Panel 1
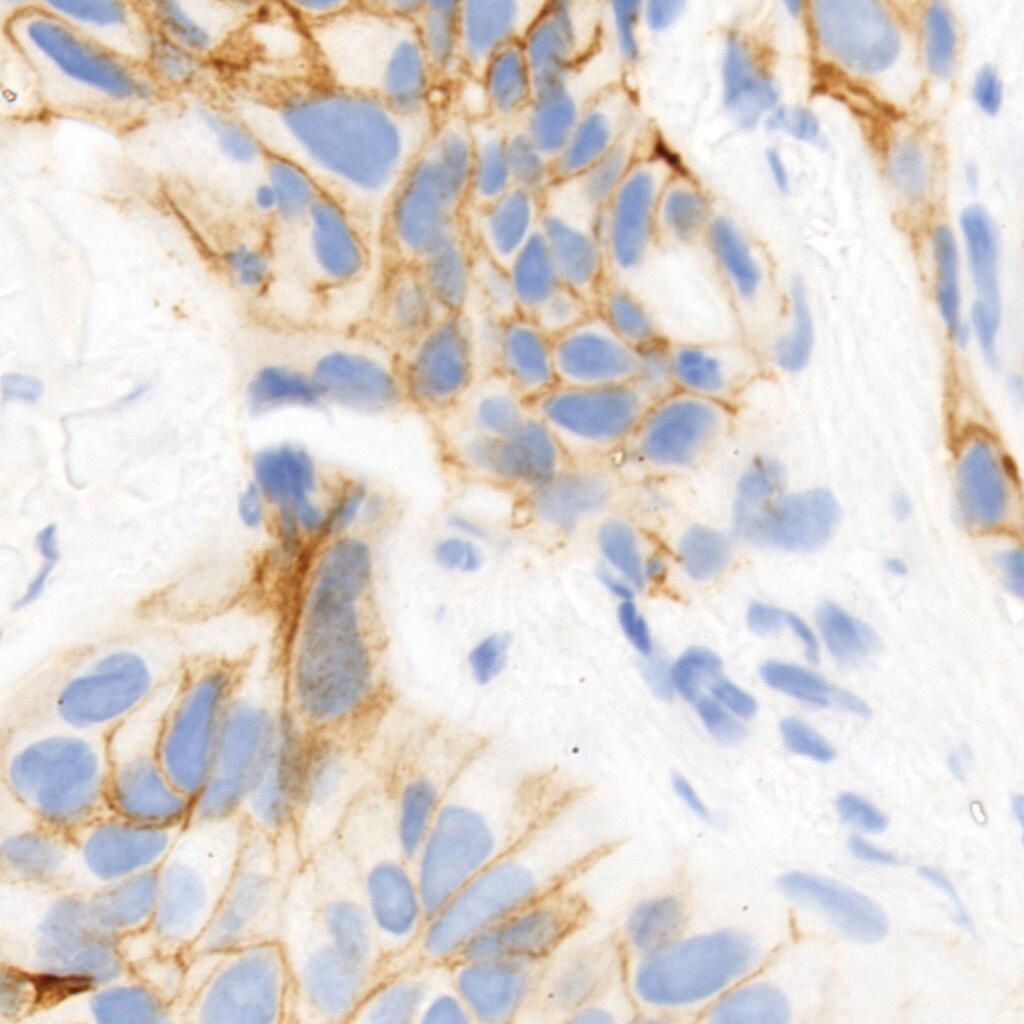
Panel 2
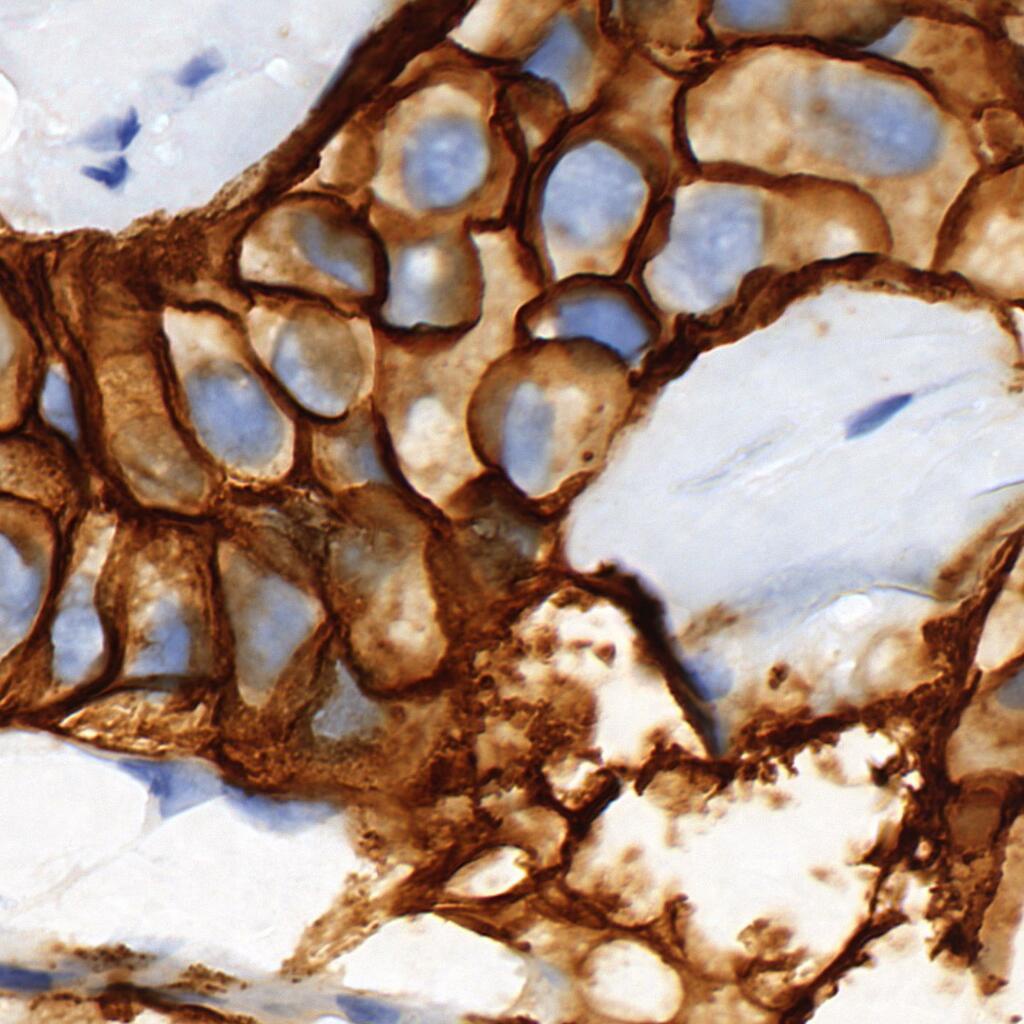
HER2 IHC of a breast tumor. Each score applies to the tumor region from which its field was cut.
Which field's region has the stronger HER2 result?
The region of Panel 2 (3+) scores higher than the region of Panel 1 (2+).
Panel 1: equivocal.
Panel 2: positive.